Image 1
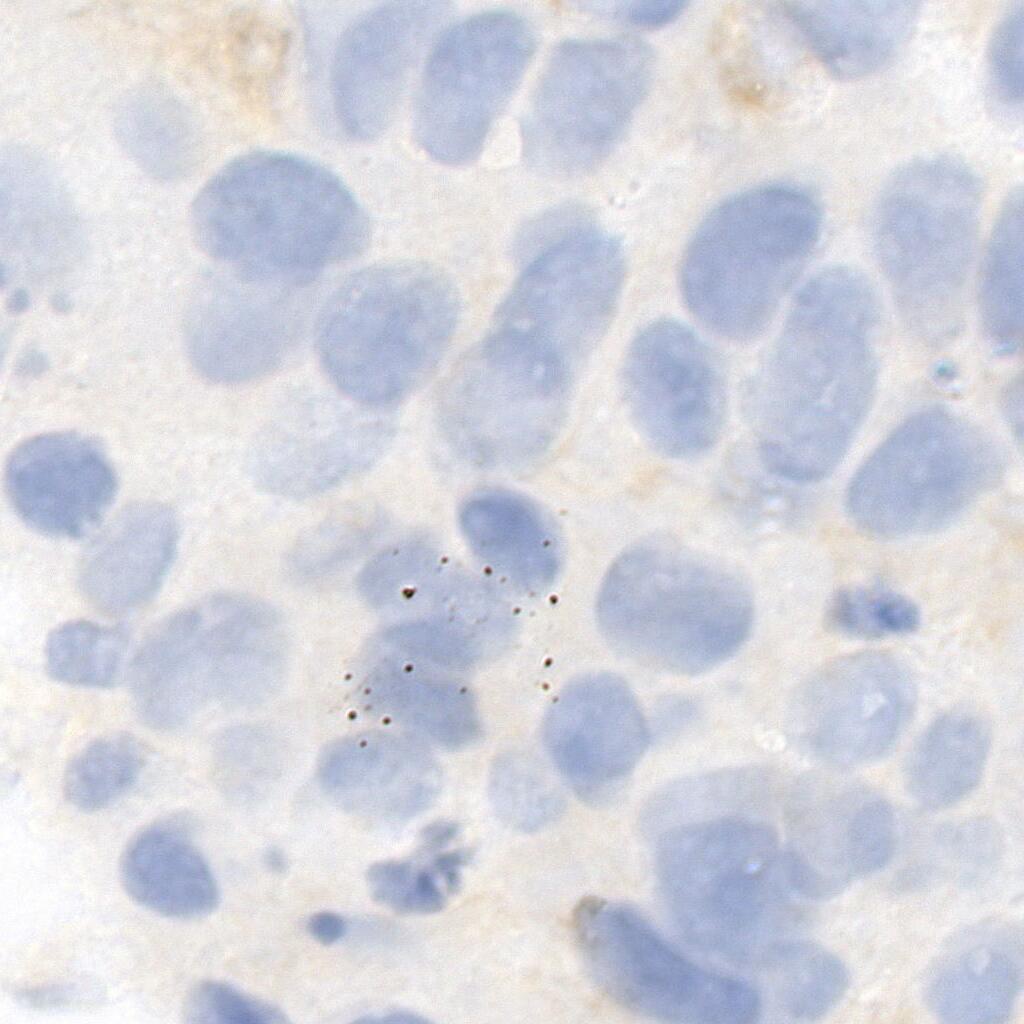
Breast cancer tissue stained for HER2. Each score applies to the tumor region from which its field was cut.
The region scores 0, which is negative.
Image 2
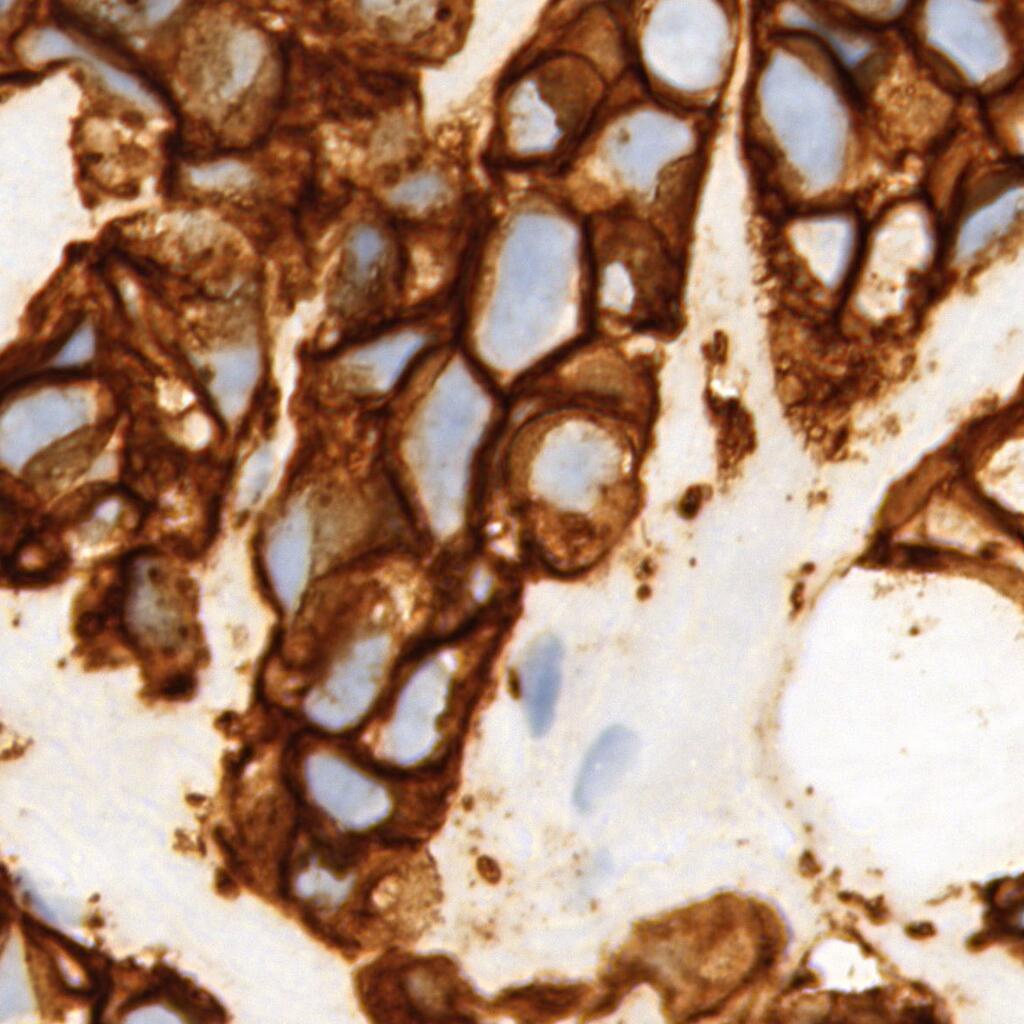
The region scores 3+, which is positive.